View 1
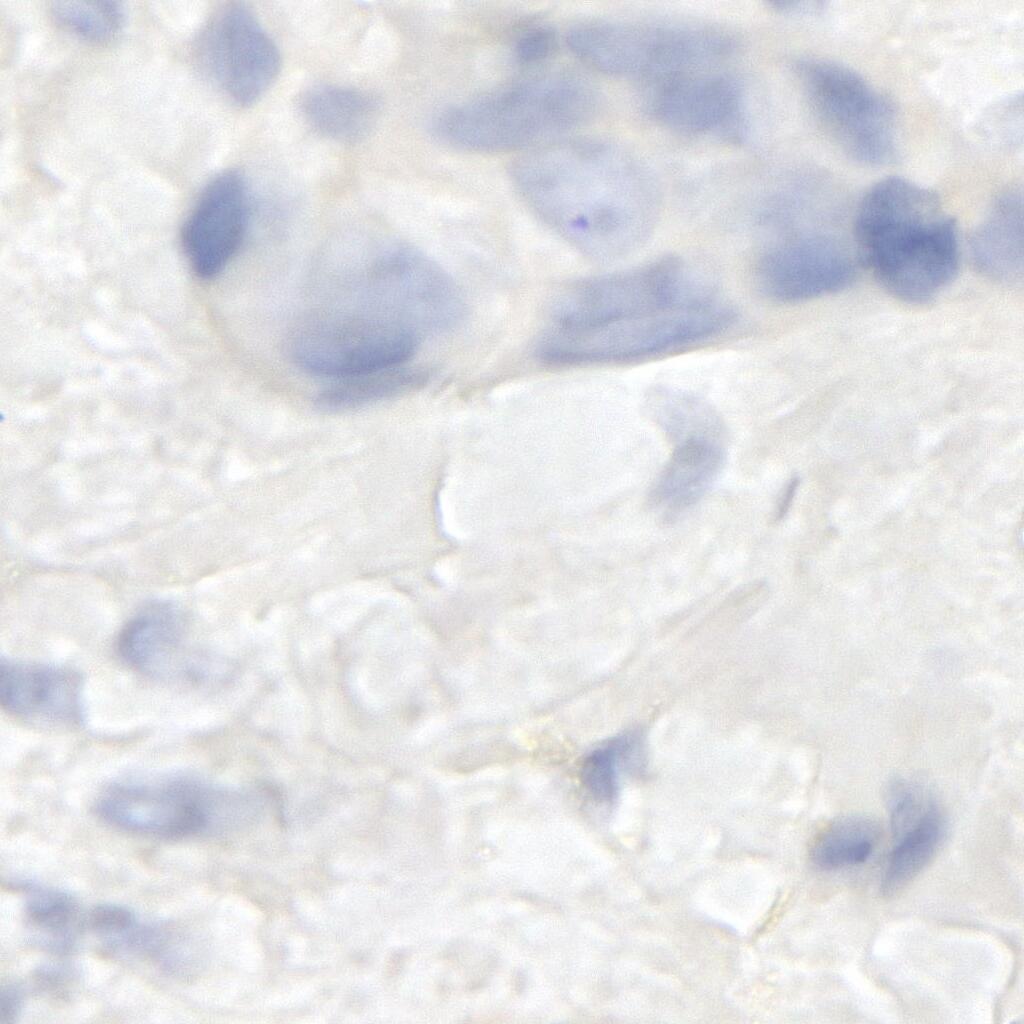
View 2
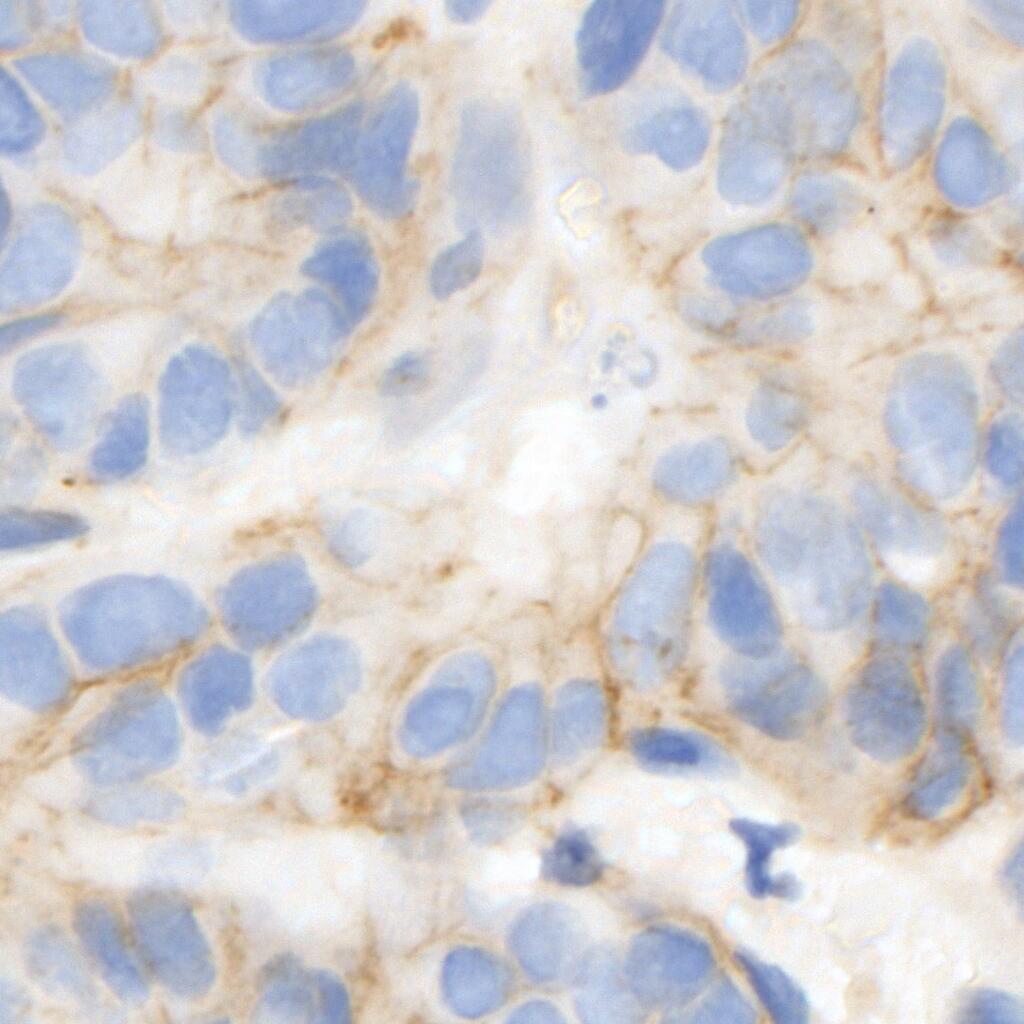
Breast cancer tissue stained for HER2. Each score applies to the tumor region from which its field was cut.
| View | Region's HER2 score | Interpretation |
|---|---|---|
| 1 | 1+ | negative |
| 2 | 1+ | negative |